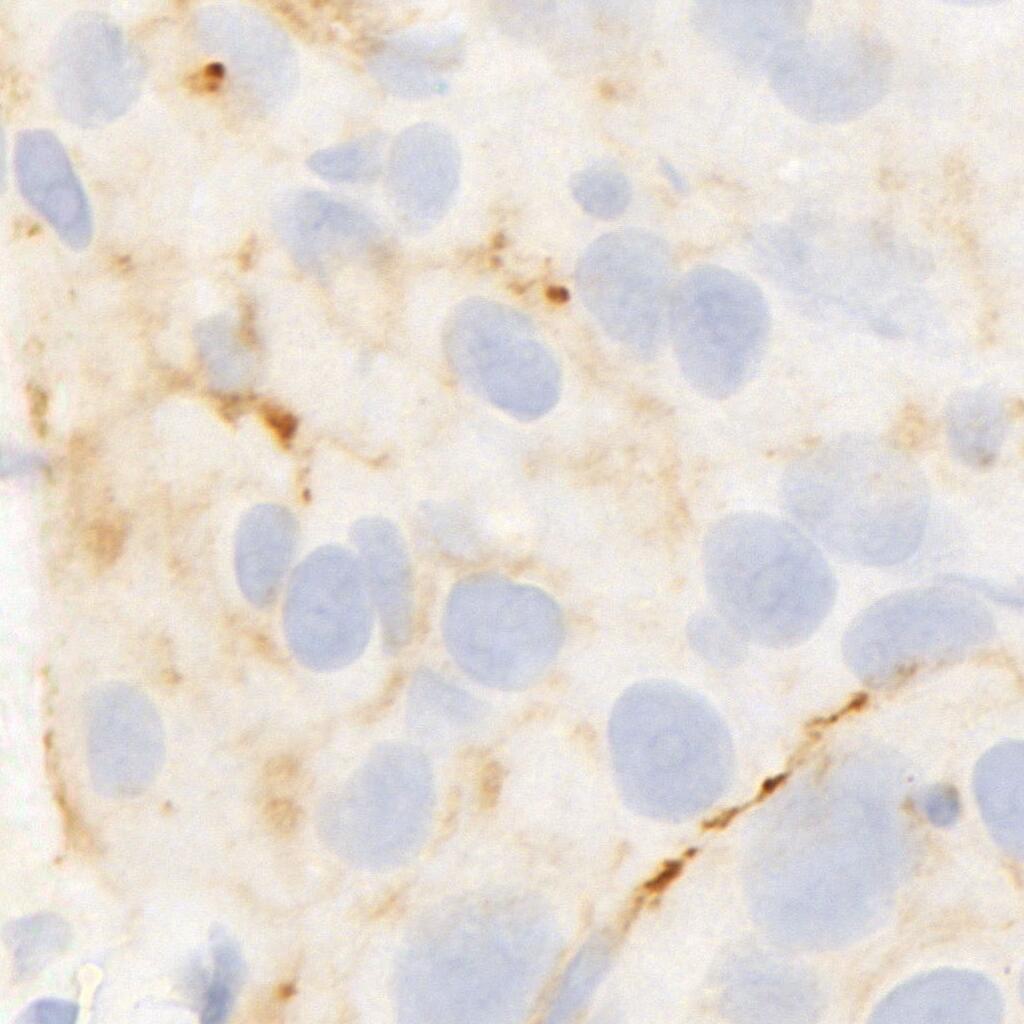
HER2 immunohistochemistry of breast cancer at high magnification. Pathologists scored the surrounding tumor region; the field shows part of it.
Region's HER2 IHC score: 1+
Interpretation: negative